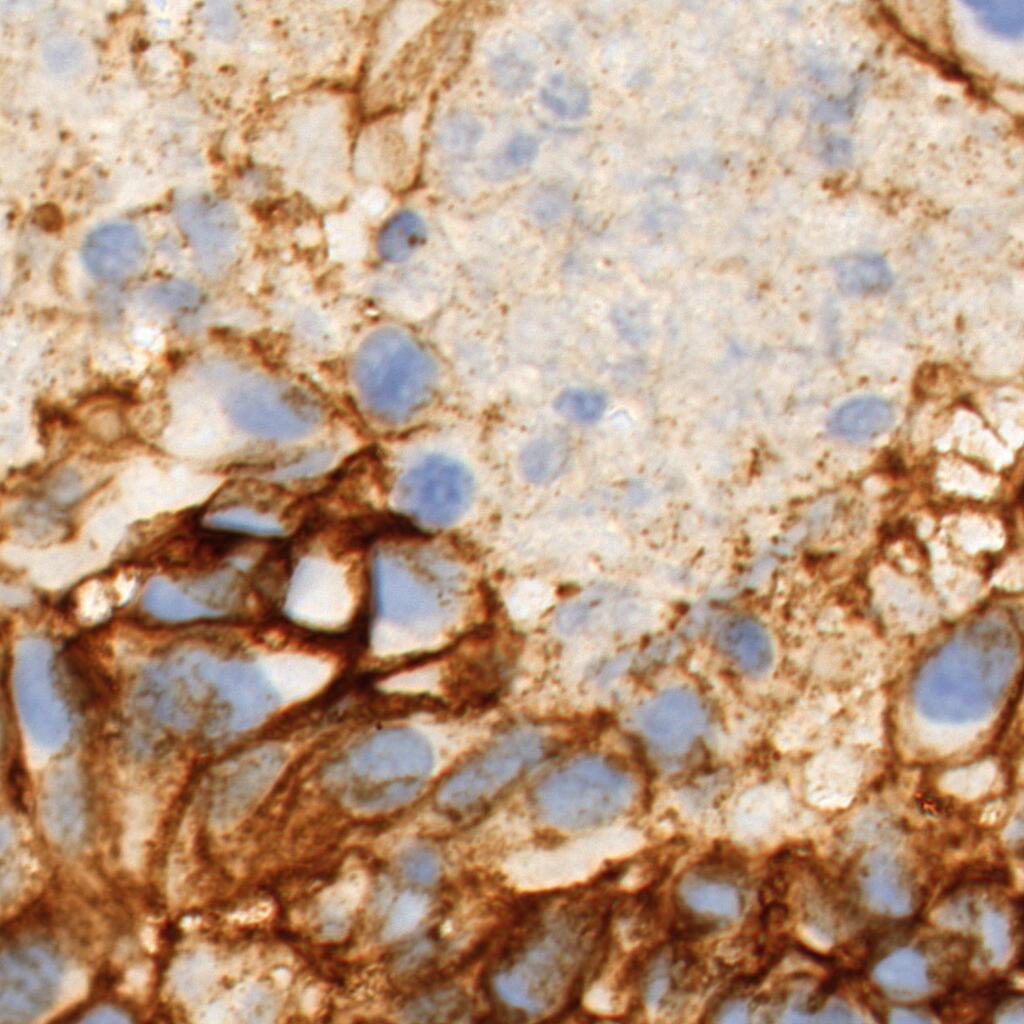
HER2 immunohistochemistry of breast cancer at high magnification.
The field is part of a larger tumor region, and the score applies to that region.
The region scores 3+, which is positive. A patient's HER2 score is read over the whole tumor, not one field.